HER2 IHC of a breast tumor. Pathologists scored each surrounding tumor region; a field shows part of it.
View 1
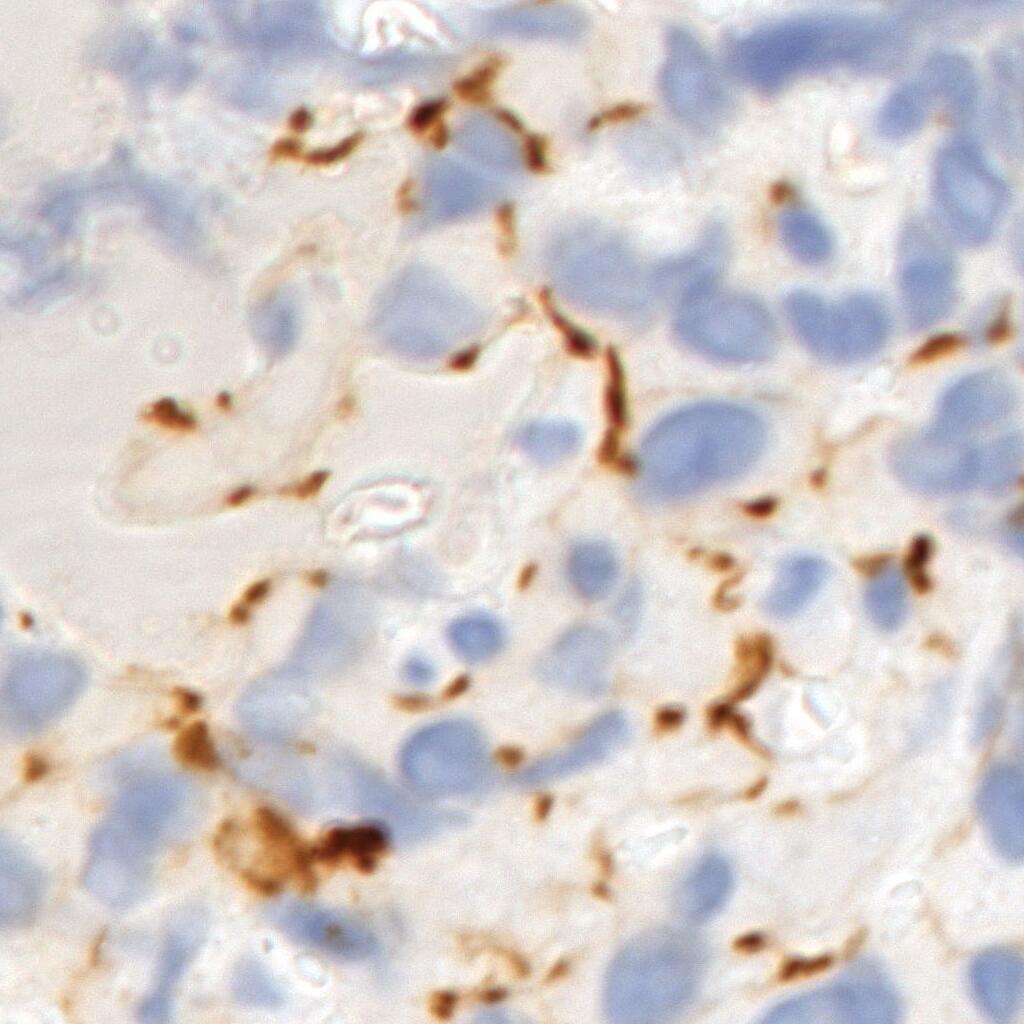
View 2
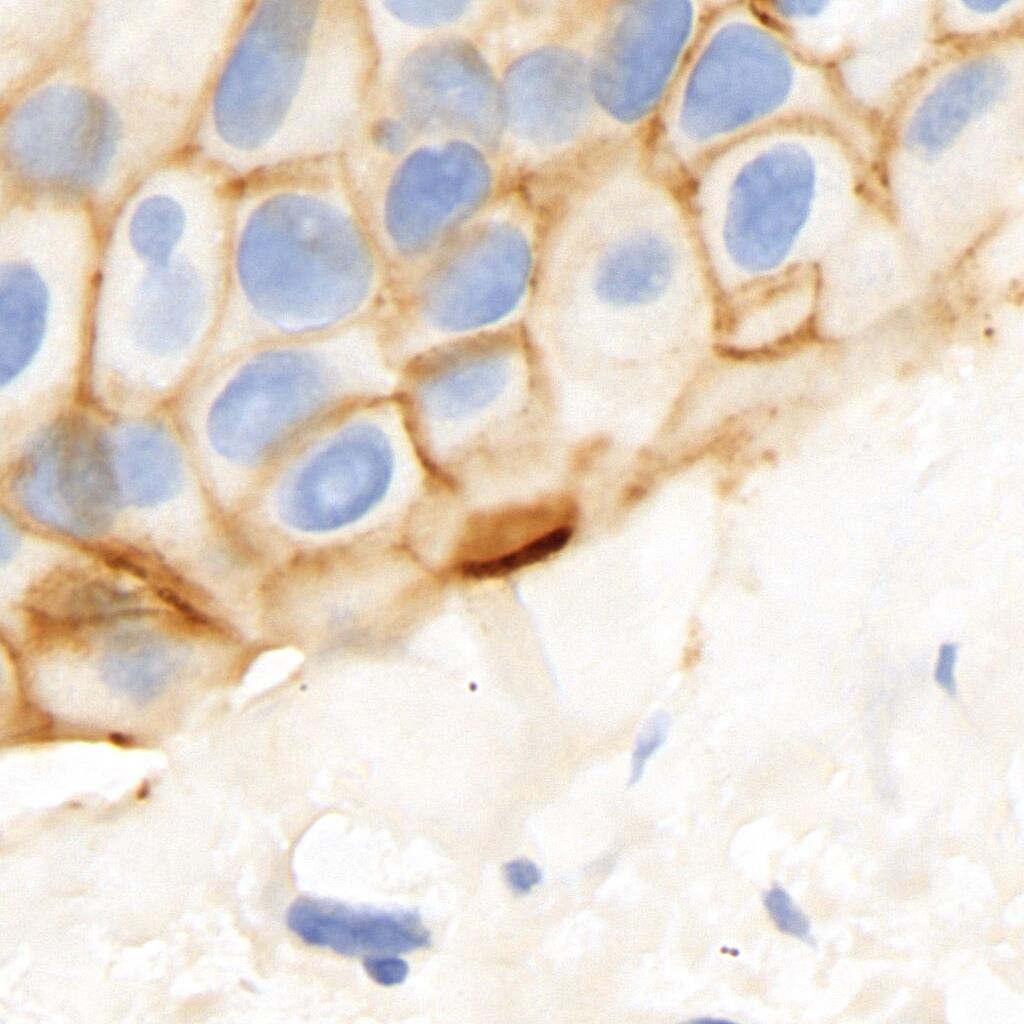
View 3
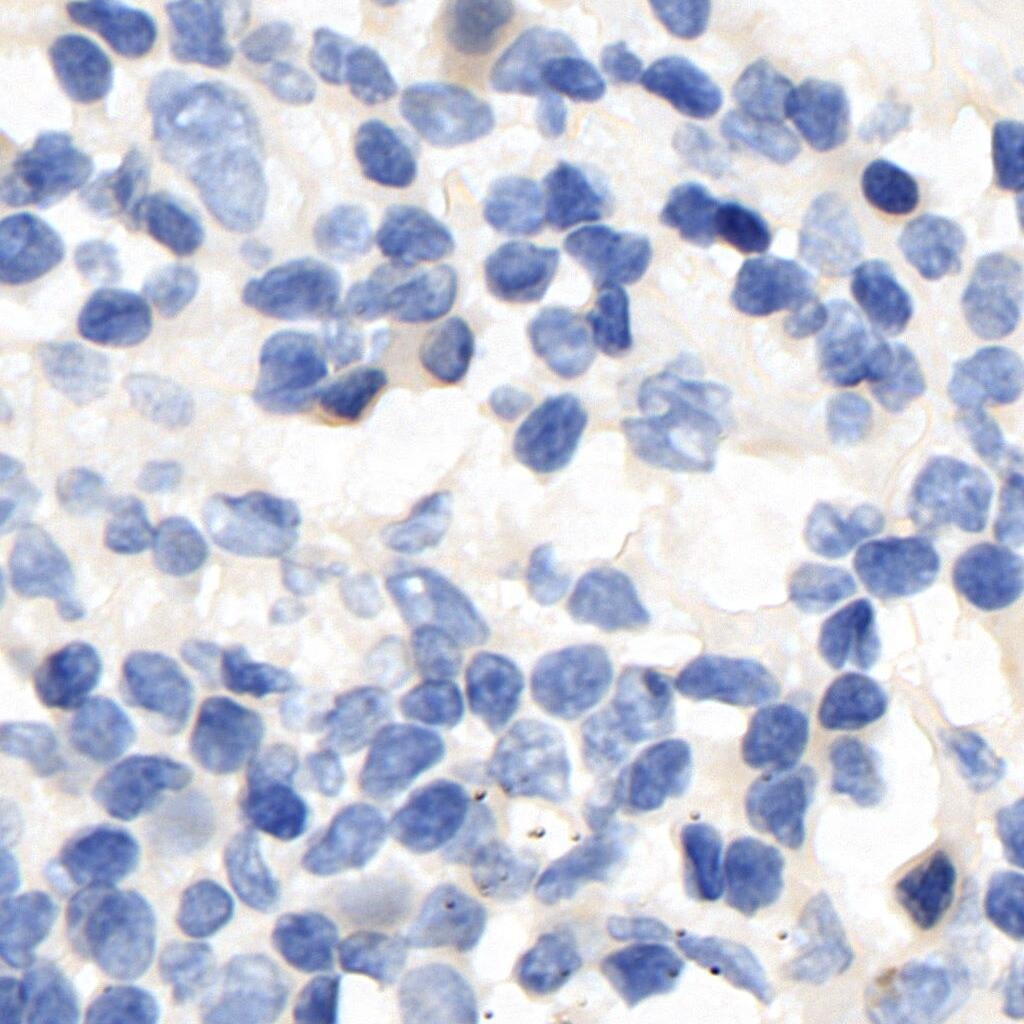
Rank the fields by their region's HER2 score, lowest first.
View 3 (0), View 1 (1+), View 2 (2+).
View 1: negative.
View 2: equivocal.
View 3: negative.